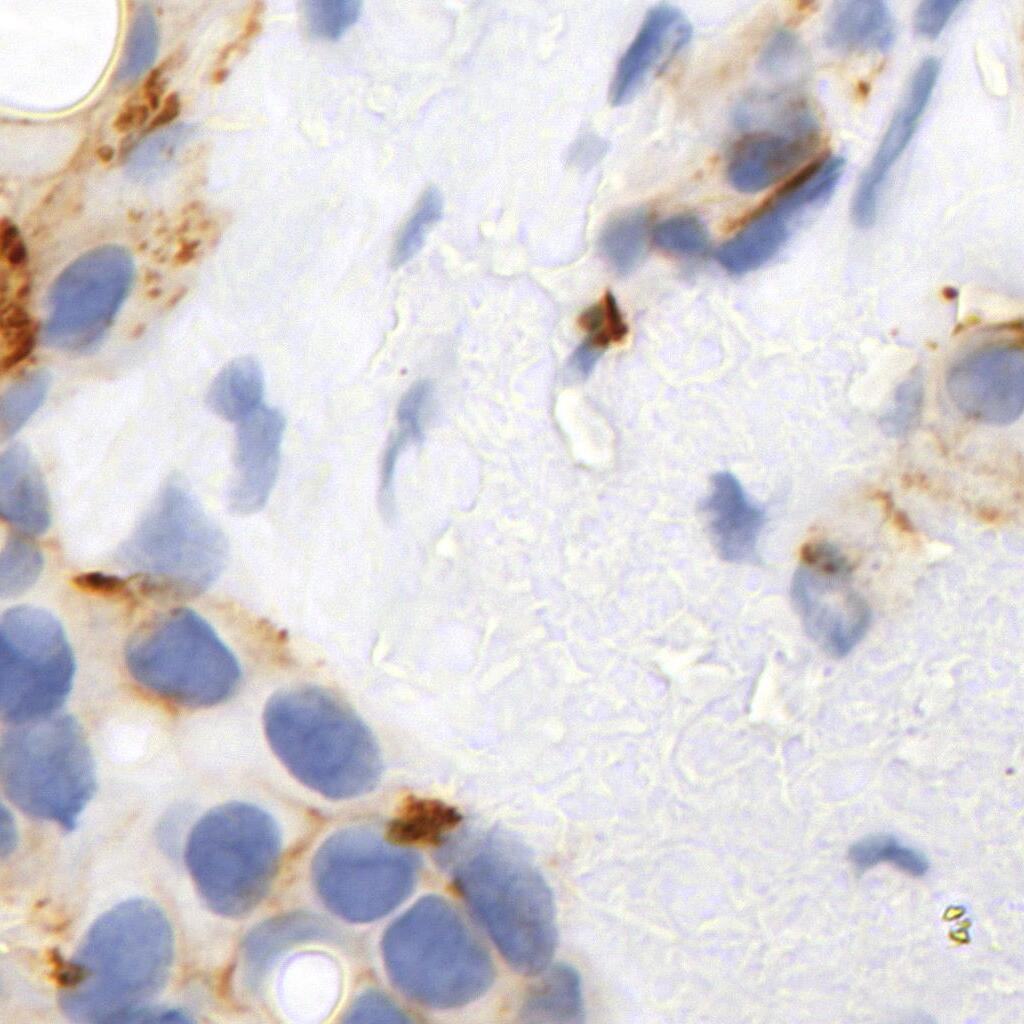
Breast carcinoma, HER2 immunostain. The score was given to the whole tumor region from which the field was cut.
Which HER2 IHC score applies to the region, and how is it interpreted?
HER2 score of the region: 1+ (negative).